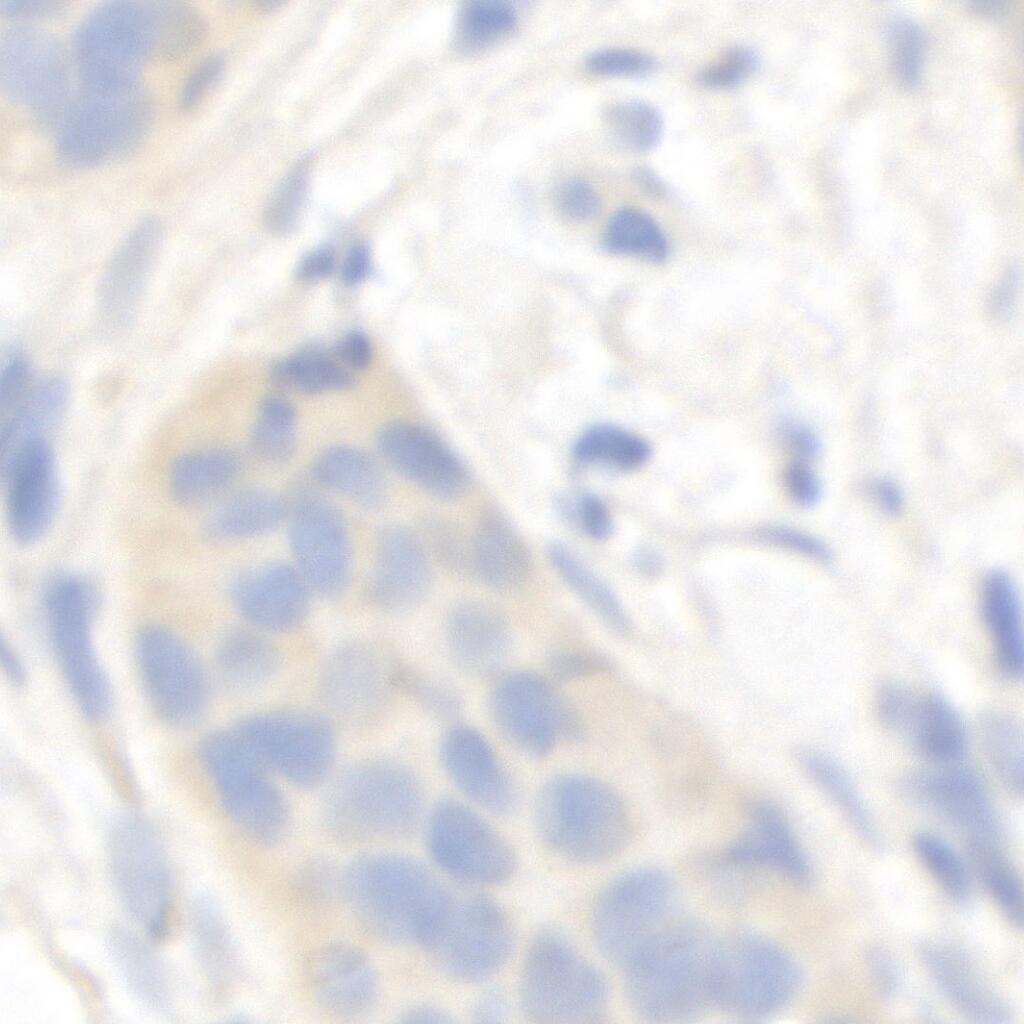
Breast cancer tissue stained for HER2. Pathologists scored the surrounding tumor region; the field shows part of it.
The region scores 0, which is negative. A patient's HER2 score is read over the whole tumor, not one field.